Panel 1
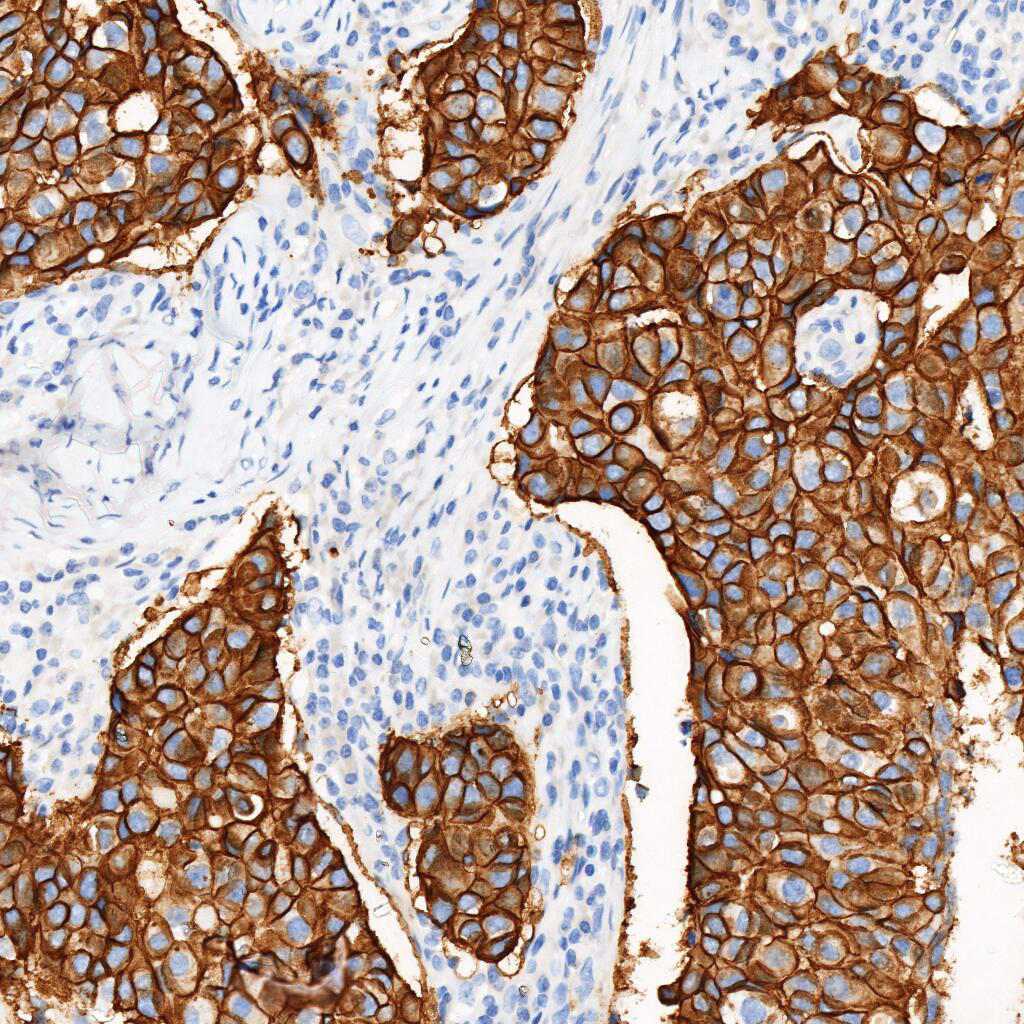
Immunostain for HER2 (ERBB2) on breast carcinoma, high-power view.
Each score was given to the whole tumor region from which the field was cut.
IHC score of the tumor region: 3+ (positive).
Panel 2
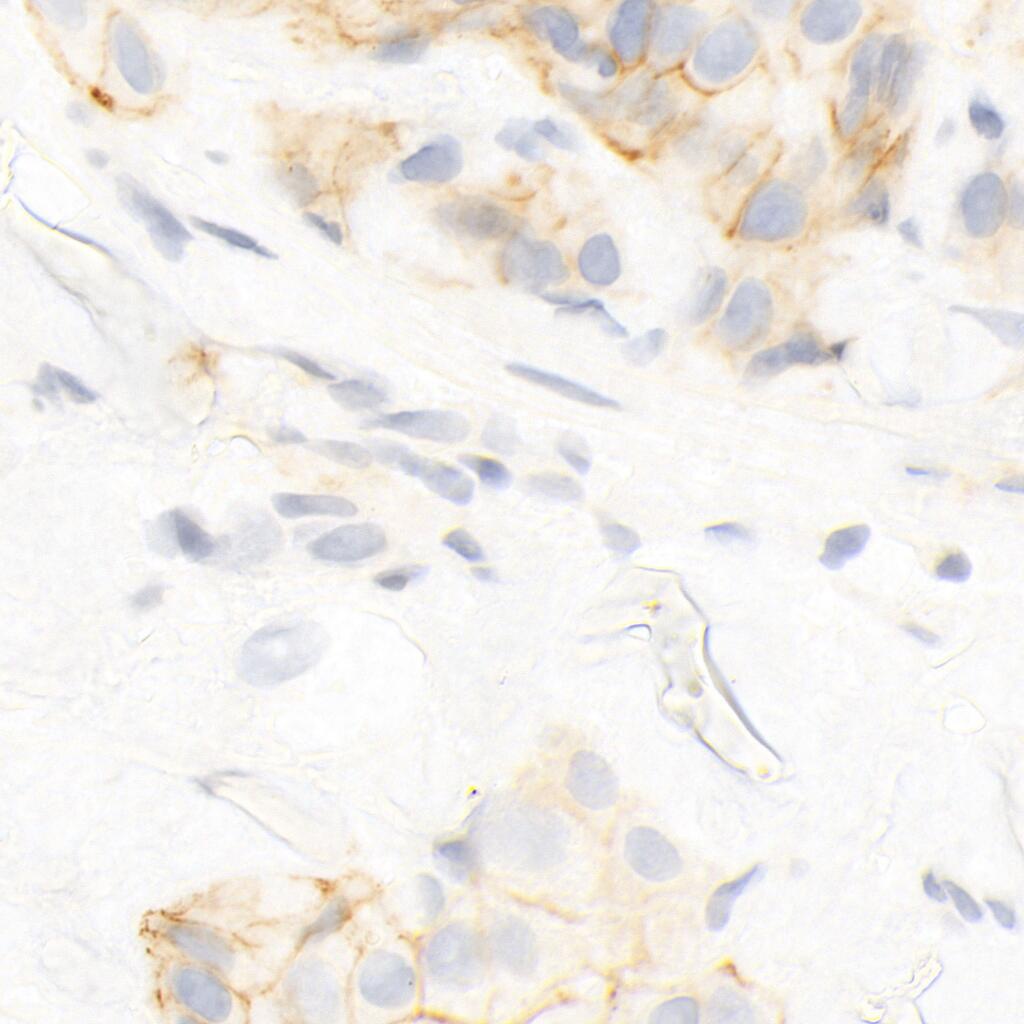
IHC score of the tumor region: 1+, negative. This score means faint or weak, incomplete membrane staining.
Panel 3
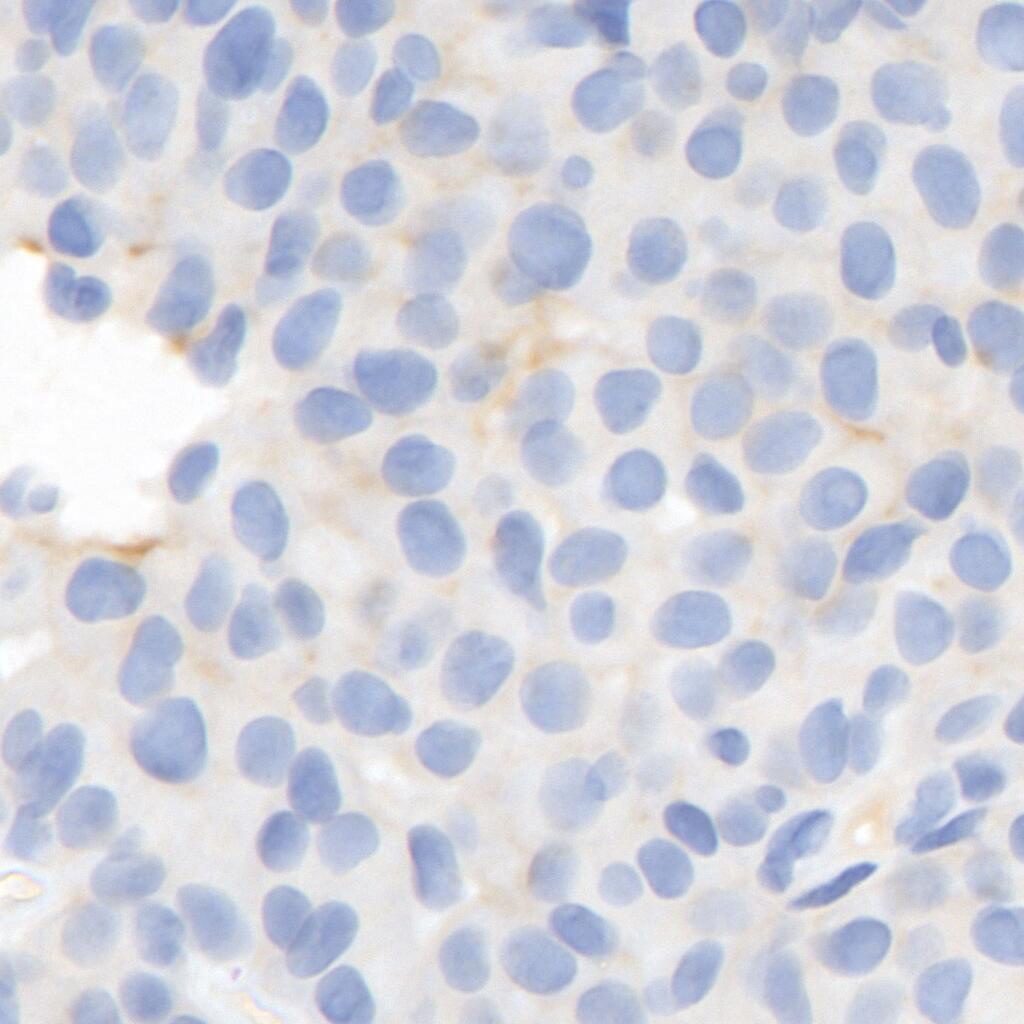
Region's HER2 IHC score: 0, negative.
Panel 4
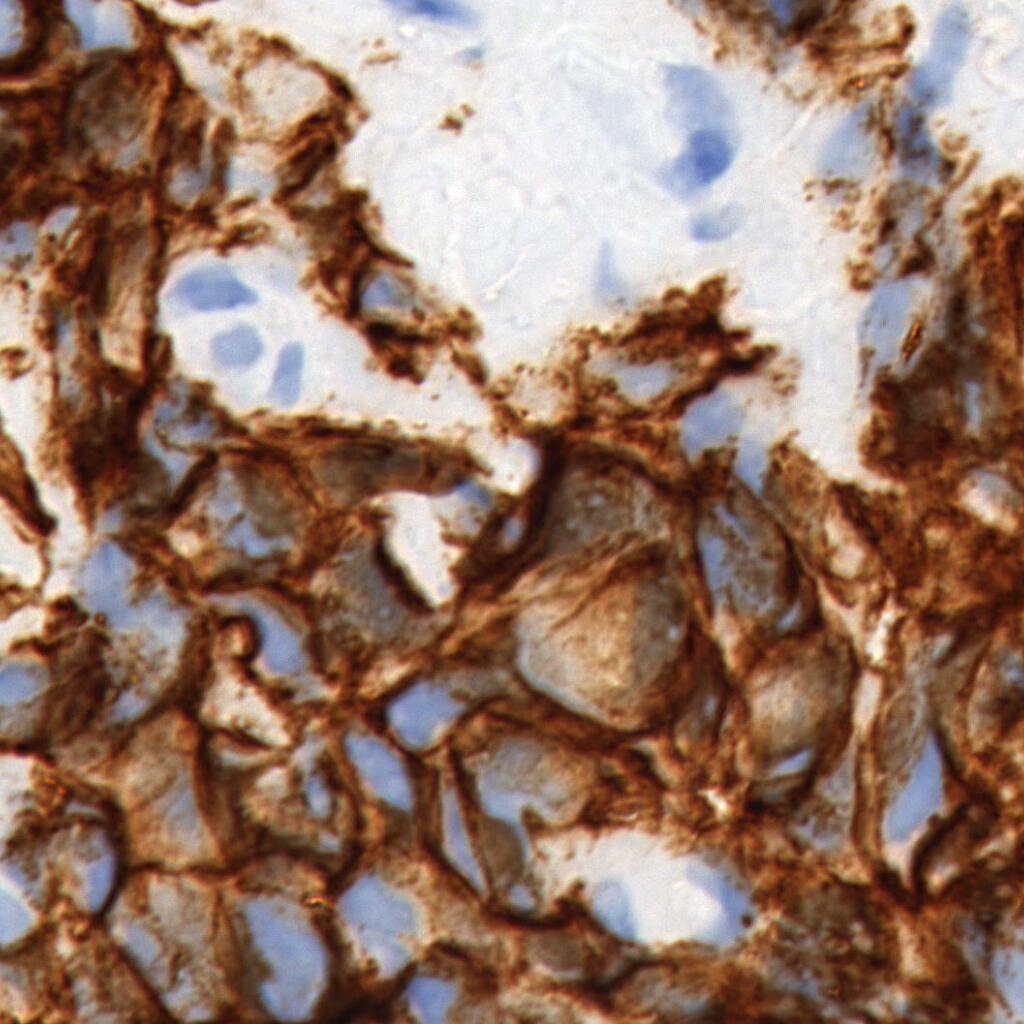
The region is positive for HER2 by immunohistochemistry (score 3+).